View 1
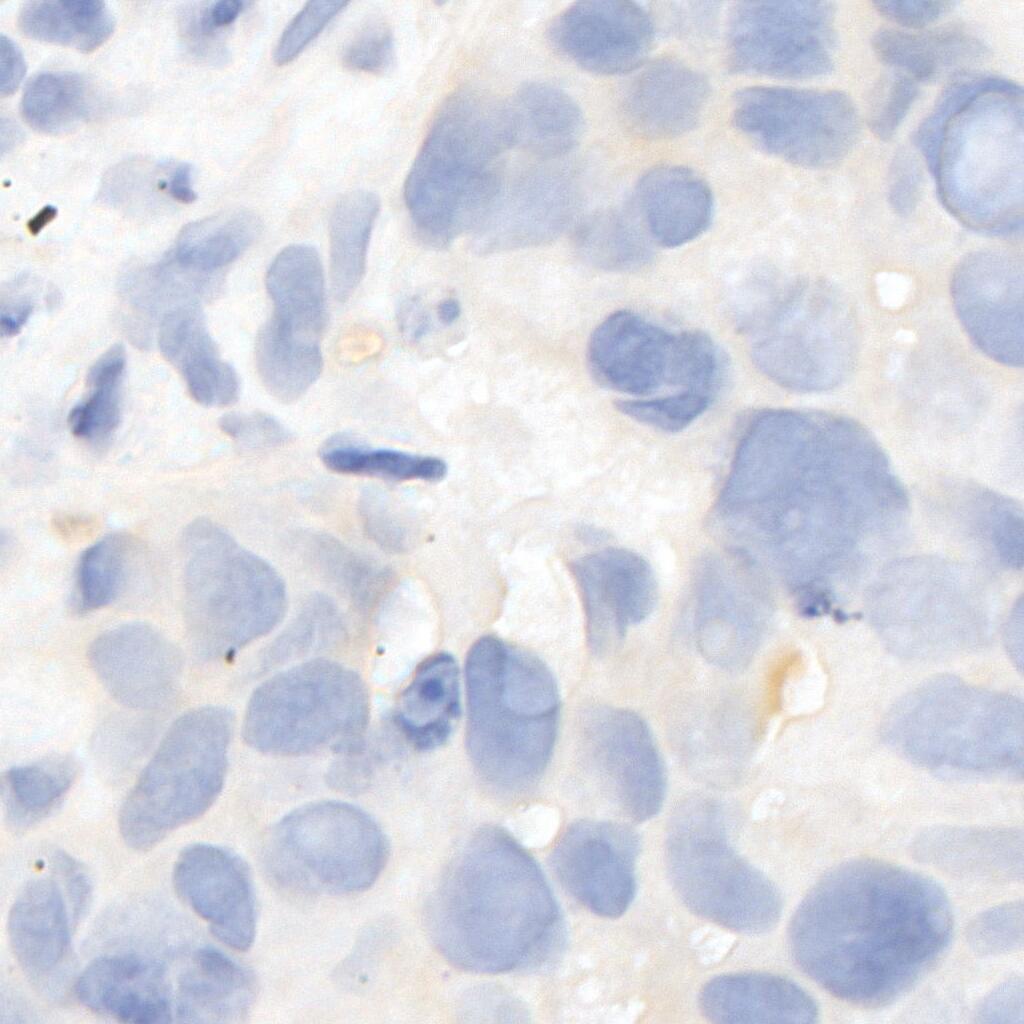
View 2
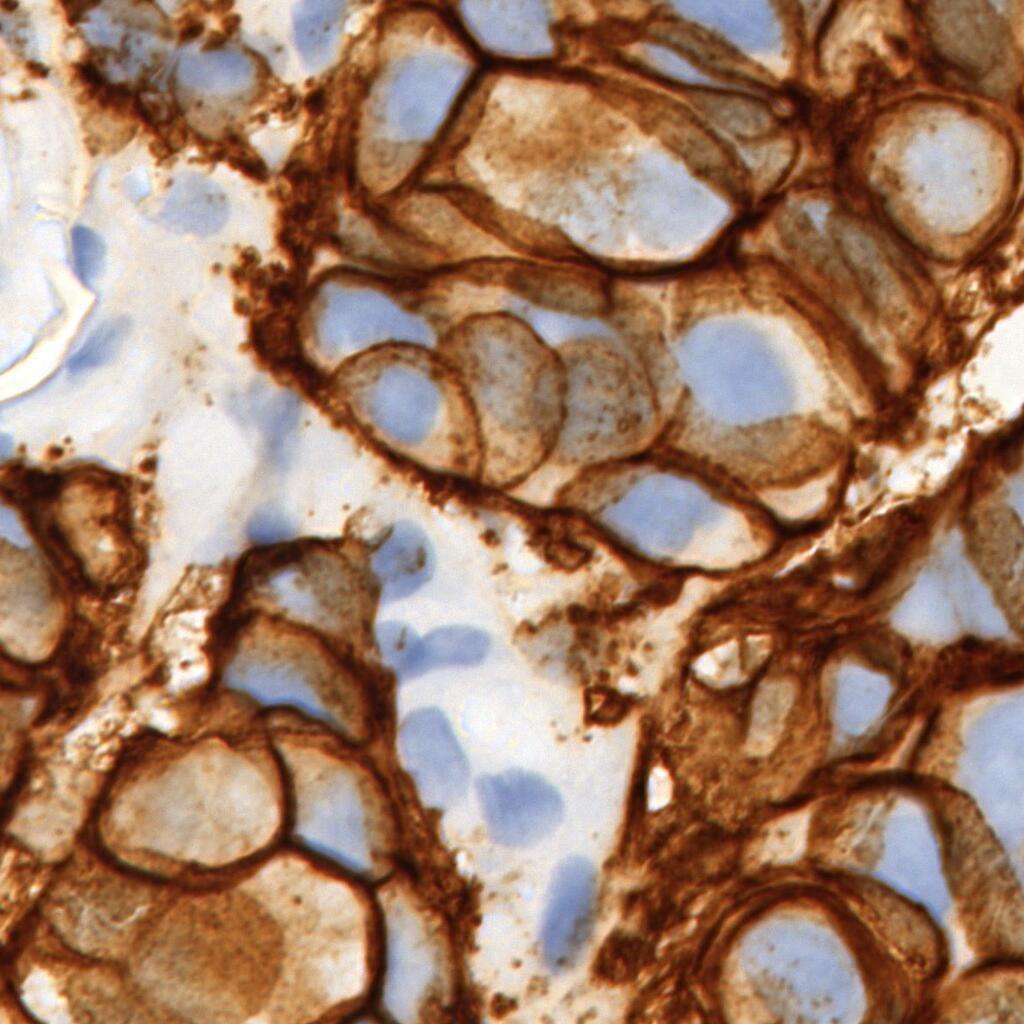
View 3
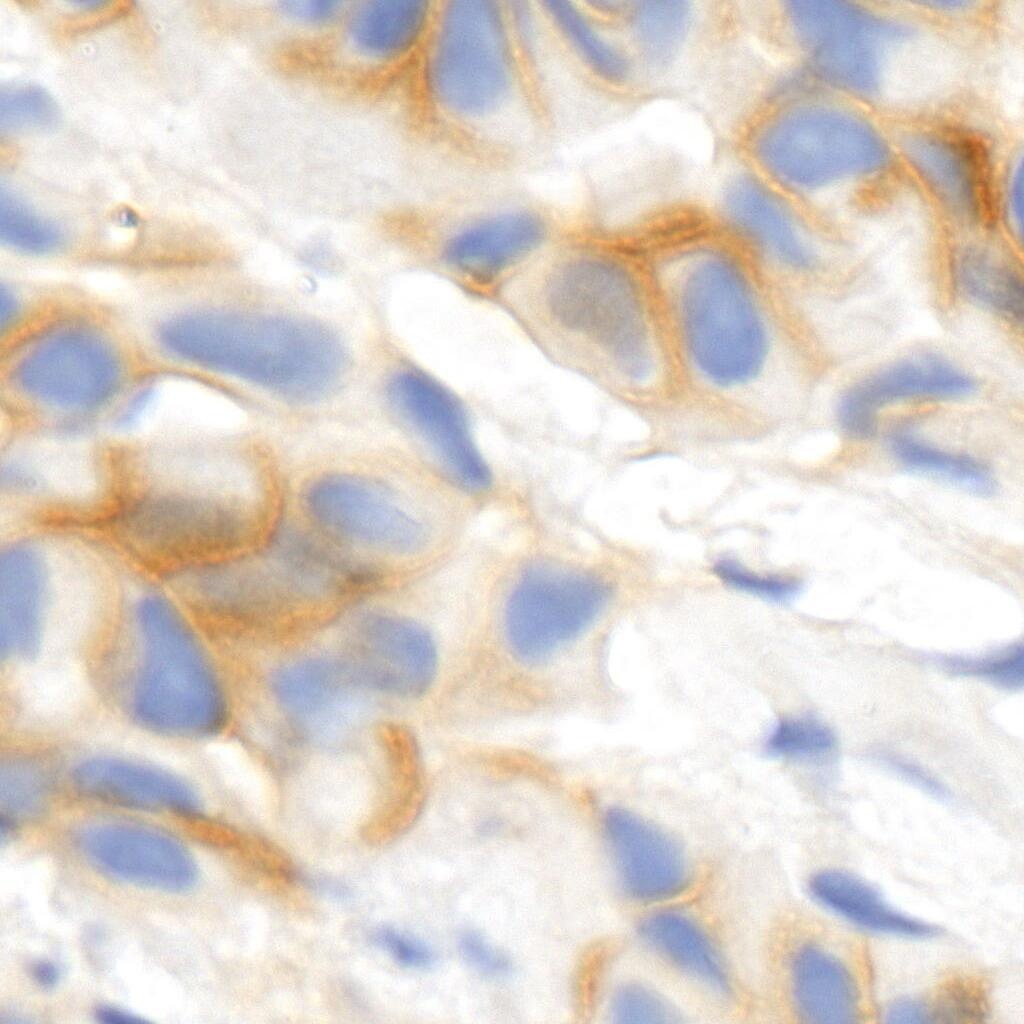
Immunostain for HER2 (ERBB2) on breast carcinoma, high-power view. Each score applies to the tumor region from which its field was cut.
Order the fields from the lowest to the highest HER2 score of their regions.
View 1 (0), View 3 (2+), View 2 (3+).
View 1: negative.
View 2: positive.
View 3: equivocal.